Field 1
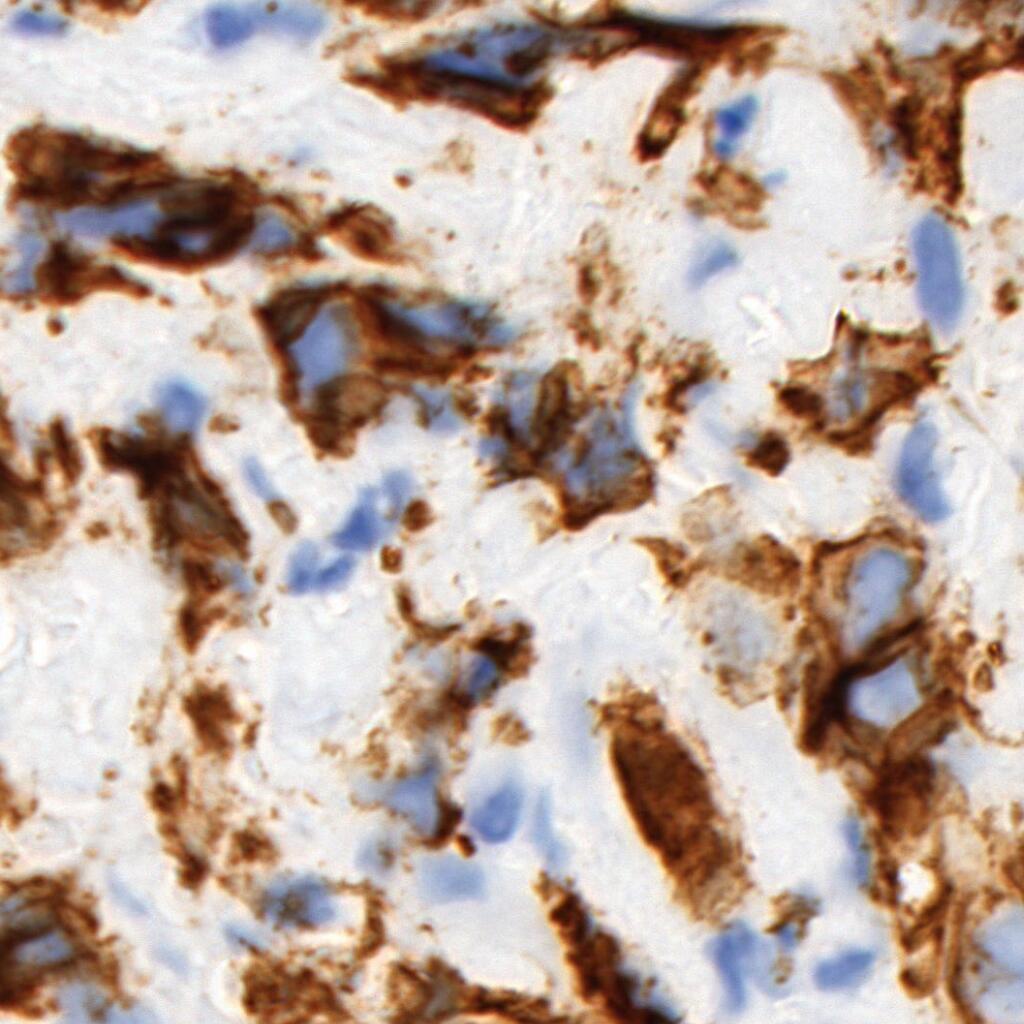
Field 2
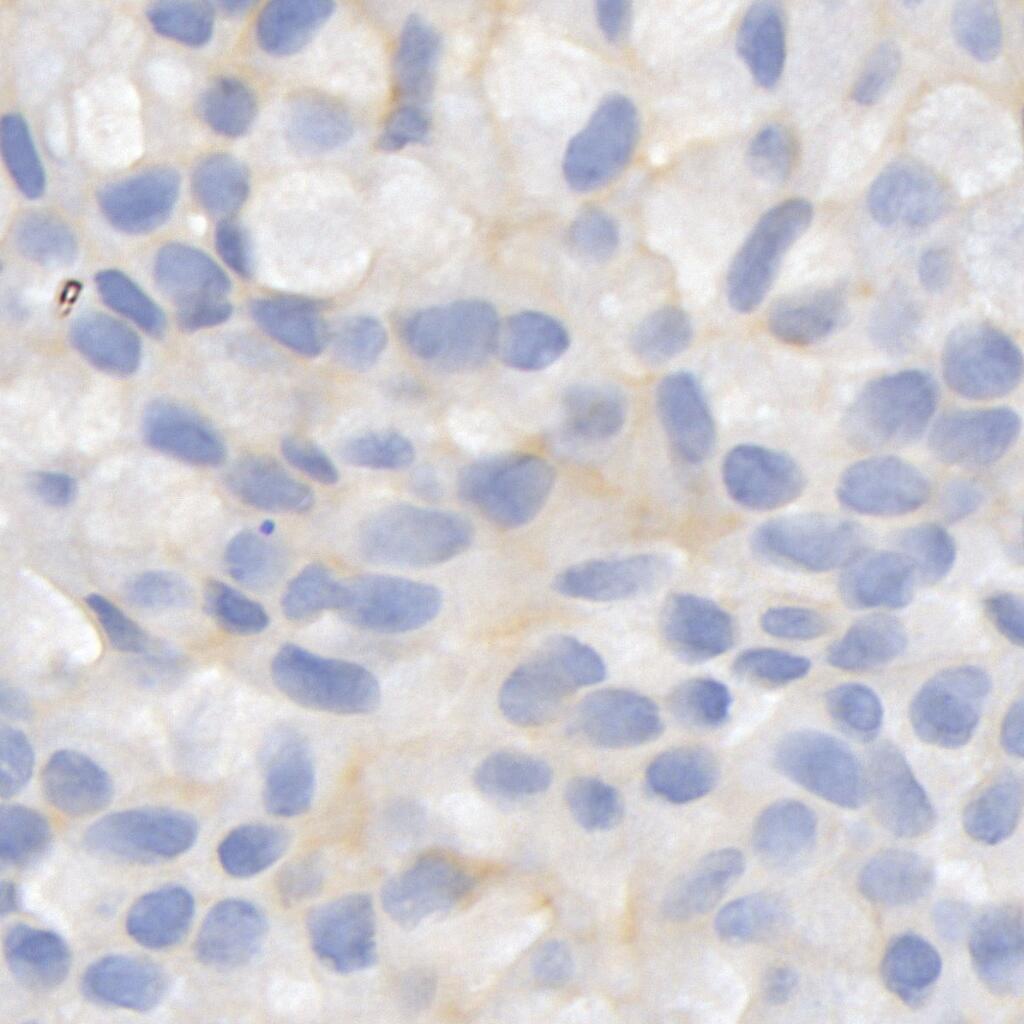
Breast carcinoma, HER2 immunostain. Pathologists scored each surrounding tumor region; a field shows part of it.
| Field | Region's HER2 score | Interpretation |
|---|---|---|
| 1 | 3+ | positive |
| 2 | 0 | negative |